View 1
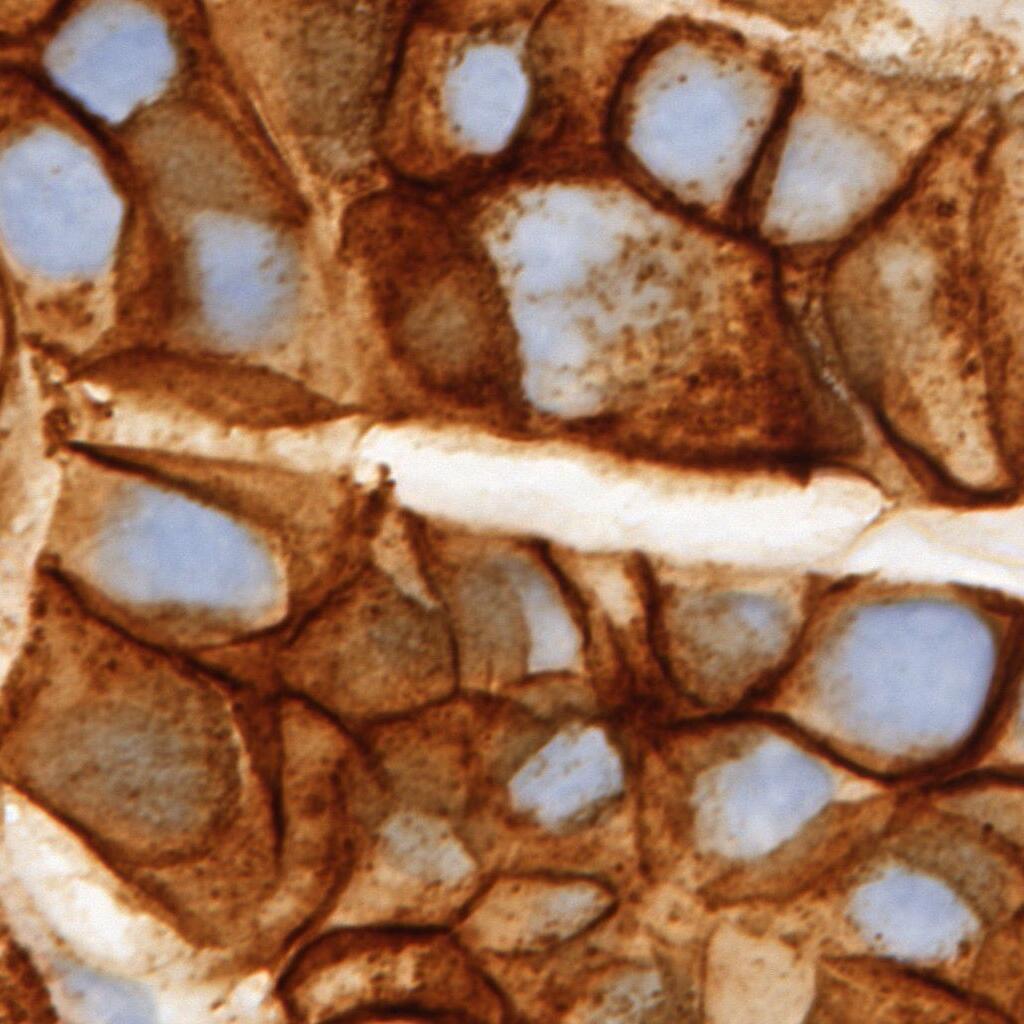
Breast carcinoma, HER2 immunostain.
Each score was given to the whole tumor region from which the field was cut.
The region scores 3+, a score defined as intense, complete circumferential membrane staining in over 10% of tumor cells. The result is positive.
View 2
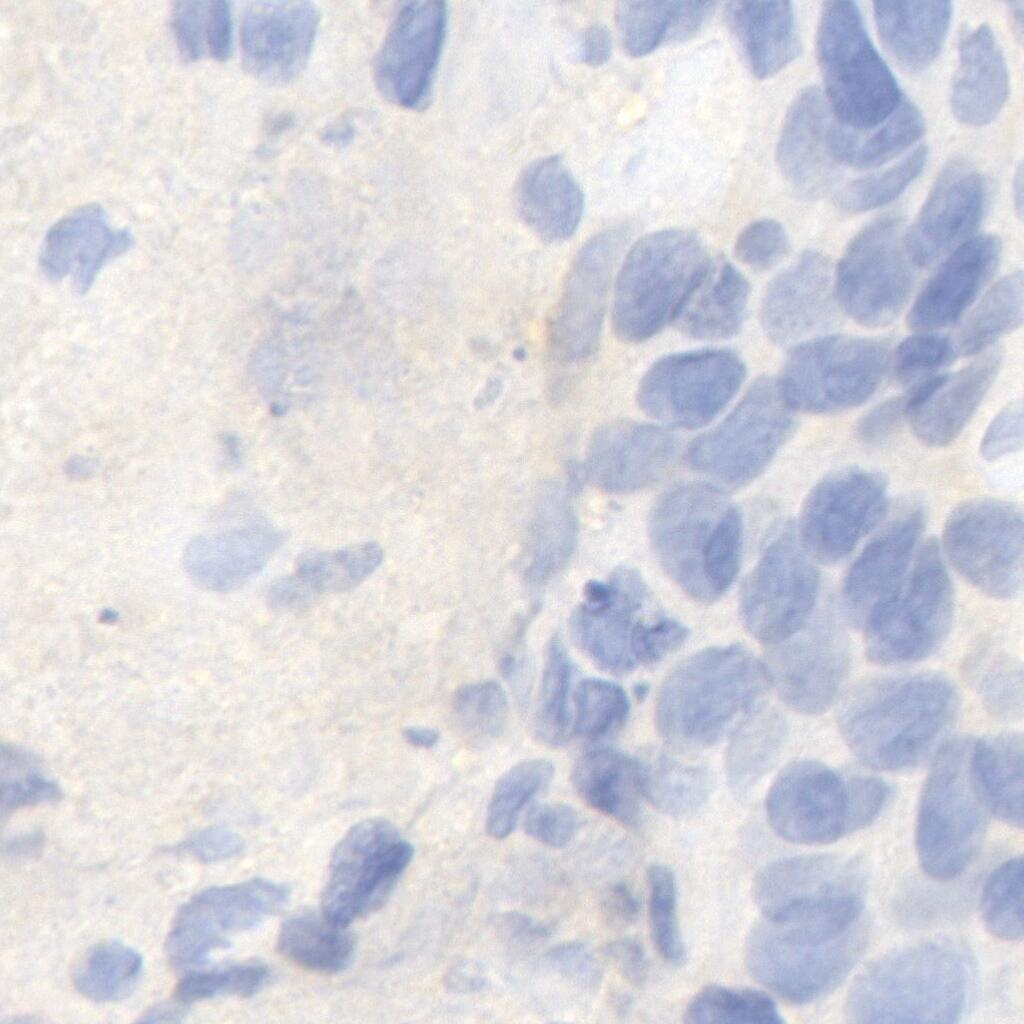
HER2 score of the region: 0, negative.
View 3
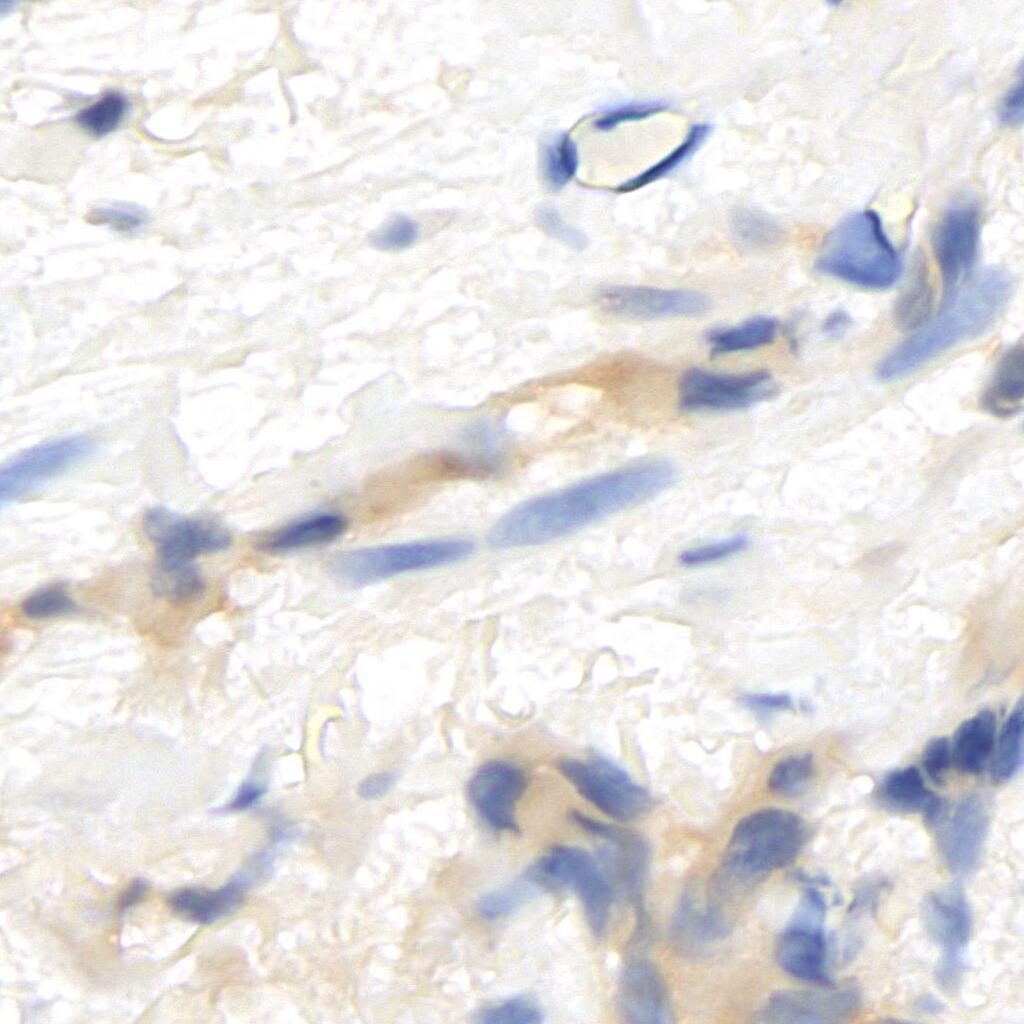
The region is negative for HER2 by immunohistochemistry (score 0).